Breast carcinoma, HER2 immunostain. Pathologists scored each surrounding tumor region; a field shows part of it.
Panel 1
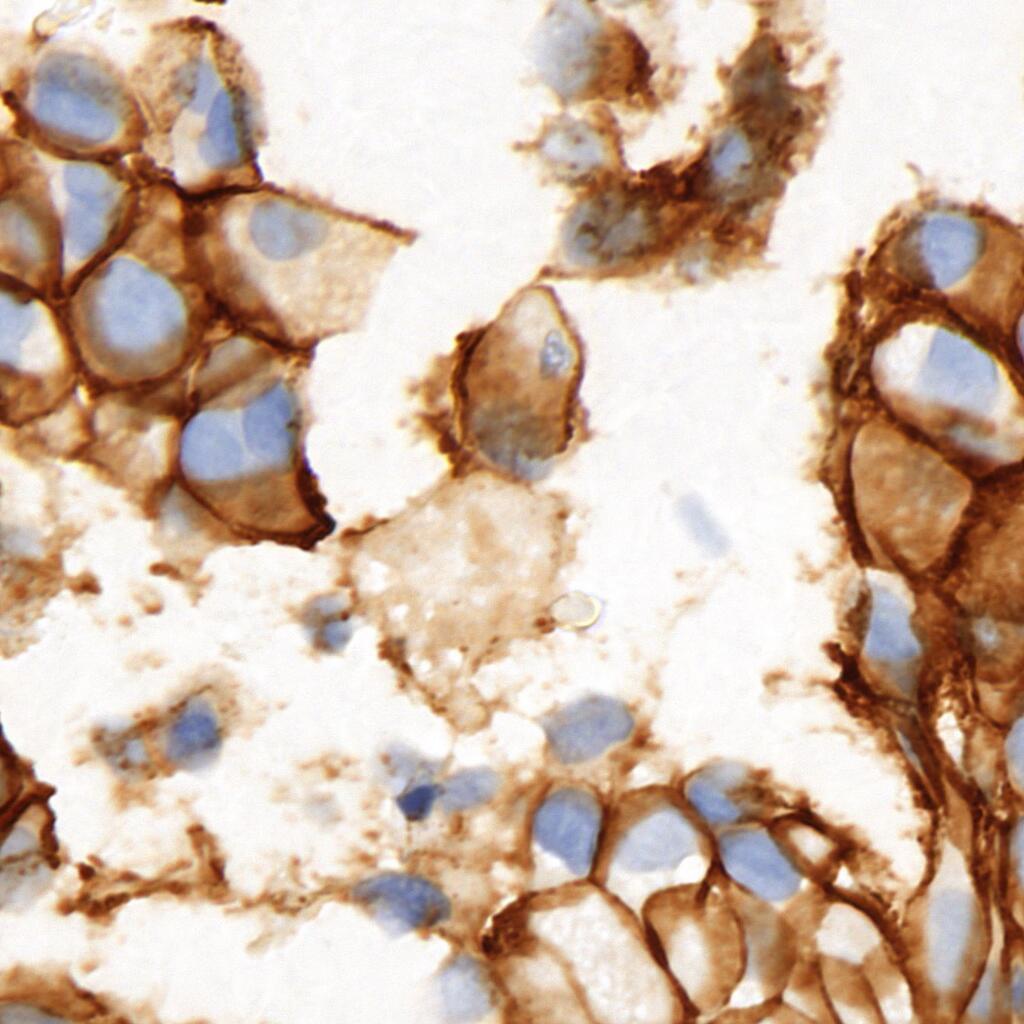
The region scores 3+, which is positive.
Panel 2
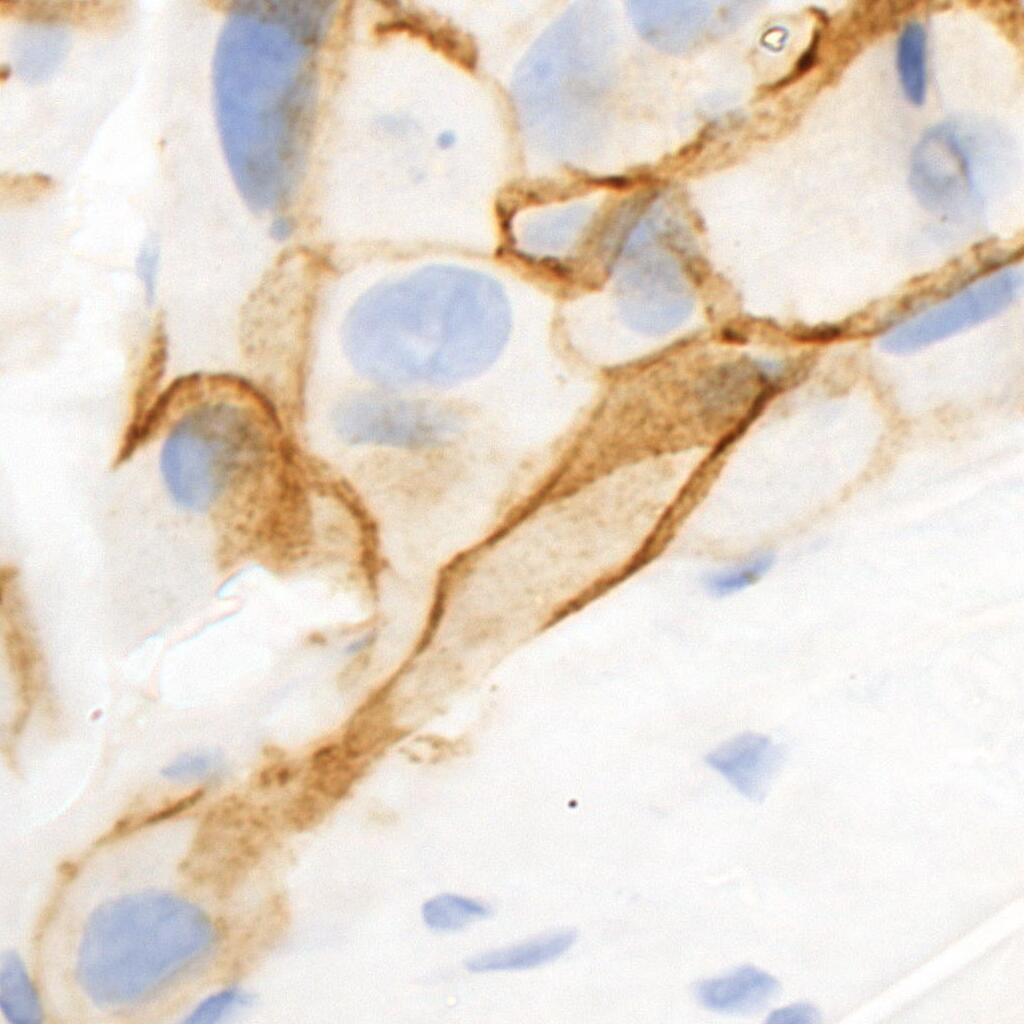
Region's HER2 IHC score: 2+ (equivocal).